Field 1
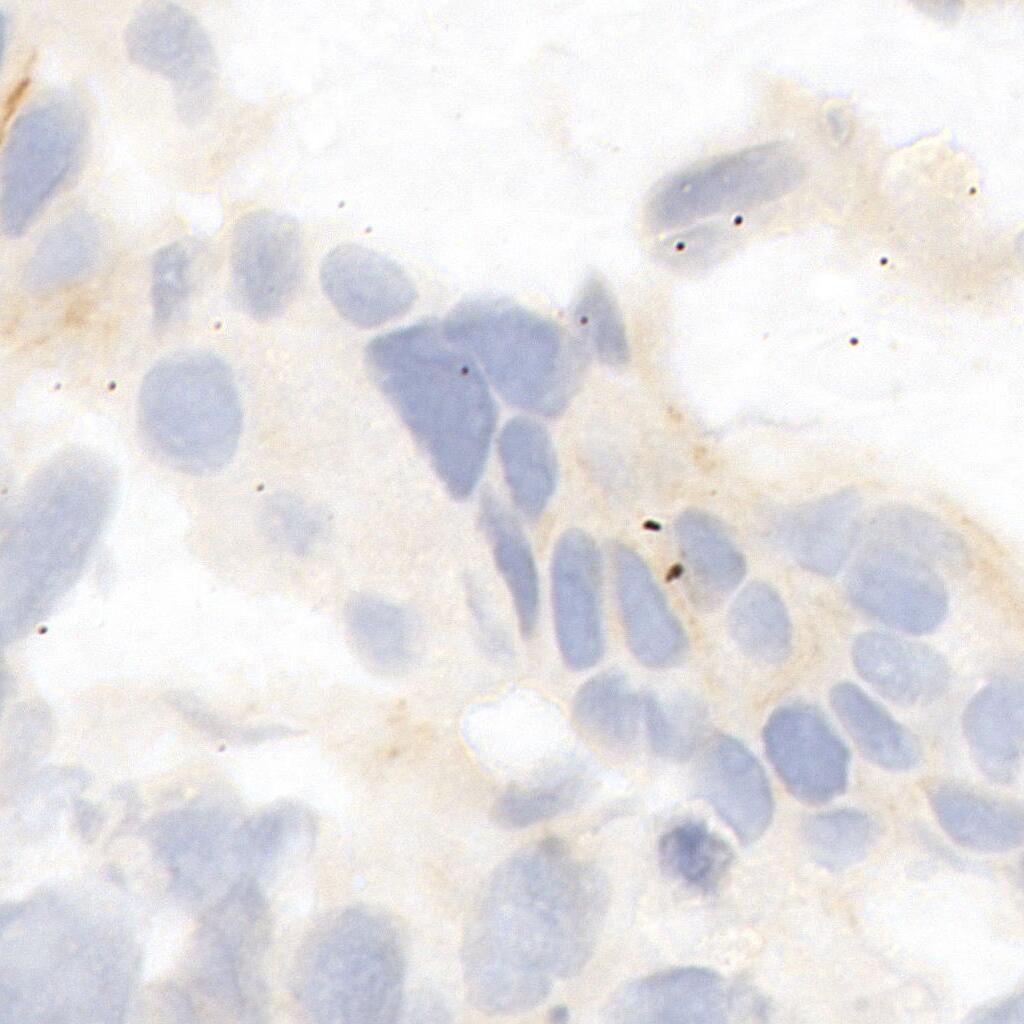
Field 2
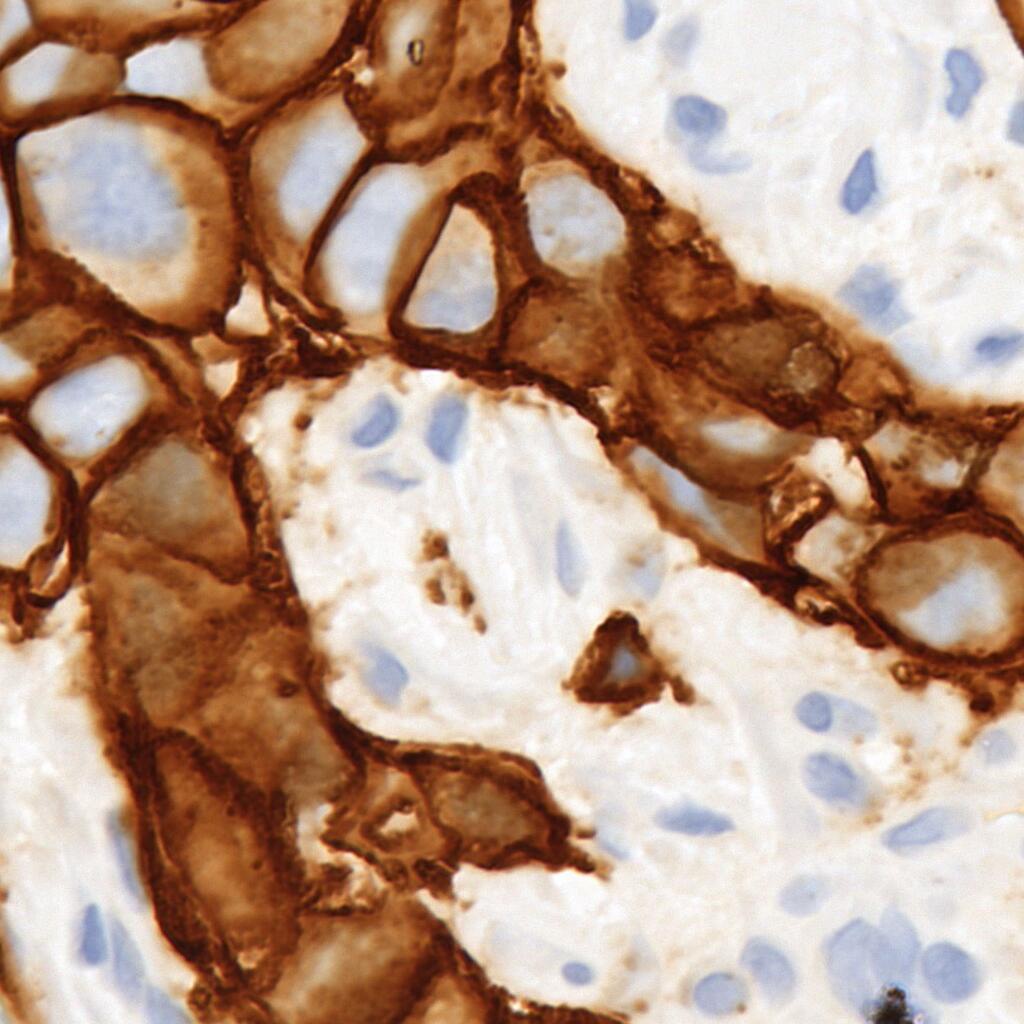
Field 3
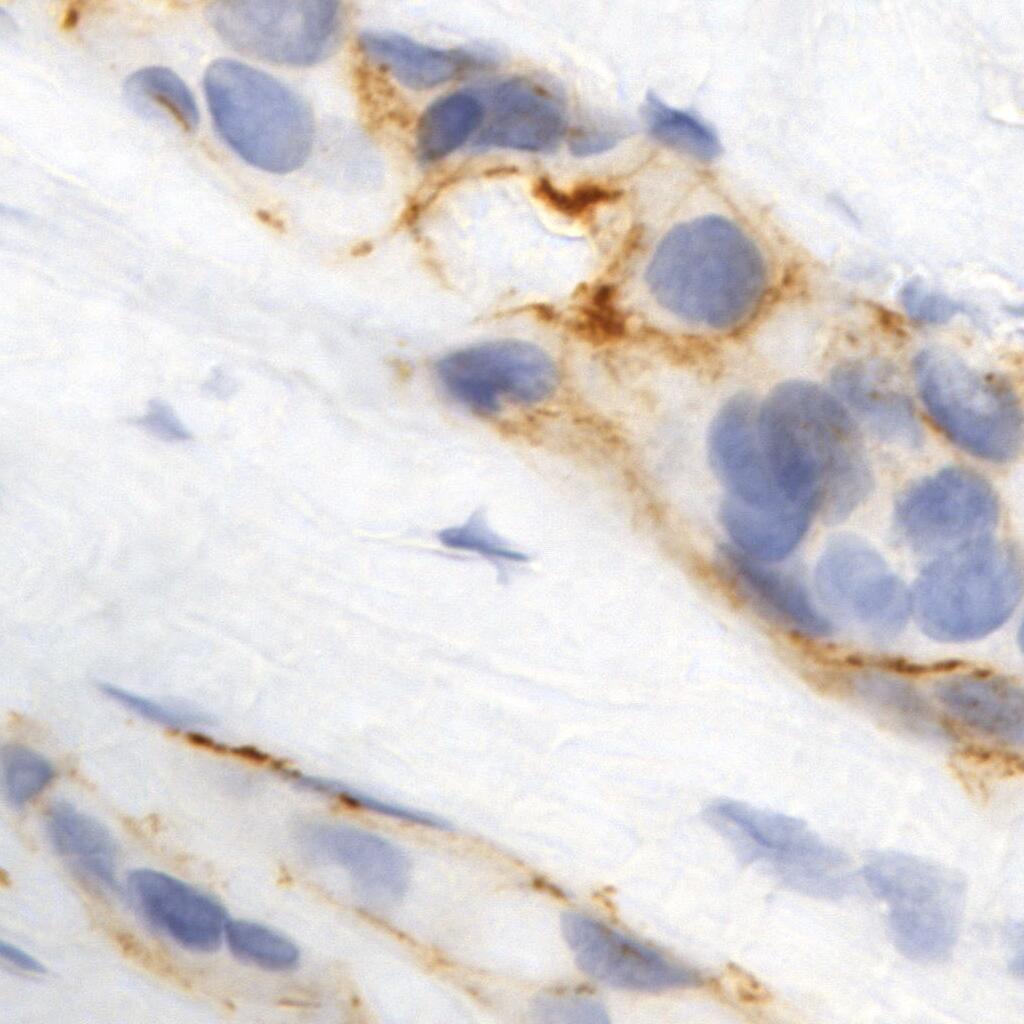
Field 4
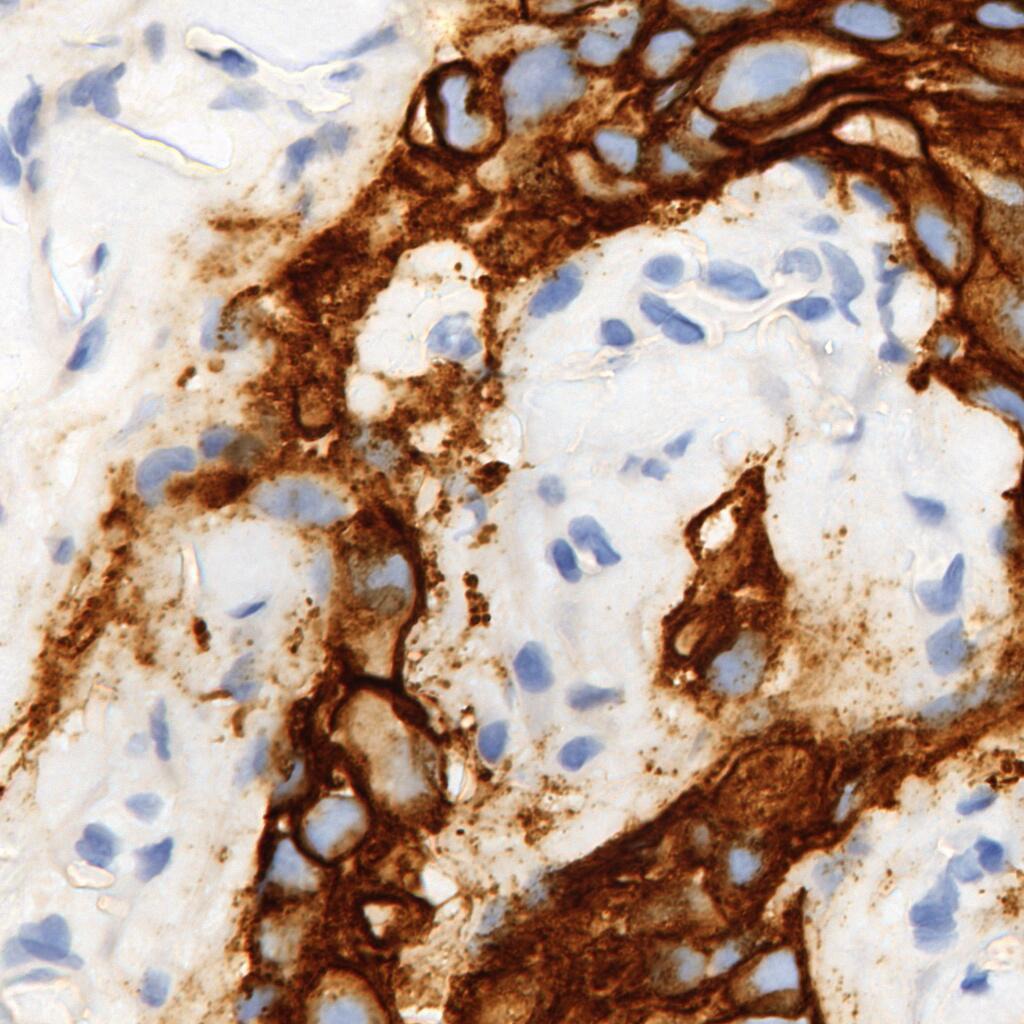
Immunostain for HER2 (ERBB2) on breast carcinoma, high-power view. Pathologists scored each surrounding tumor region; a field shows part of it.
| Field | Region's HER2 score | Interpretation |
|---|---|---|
| 1 | 0 | negative |
| 2 | 3+ | positive |
| 3 | 1+ | negative |
| 4 | 3+ | positive |